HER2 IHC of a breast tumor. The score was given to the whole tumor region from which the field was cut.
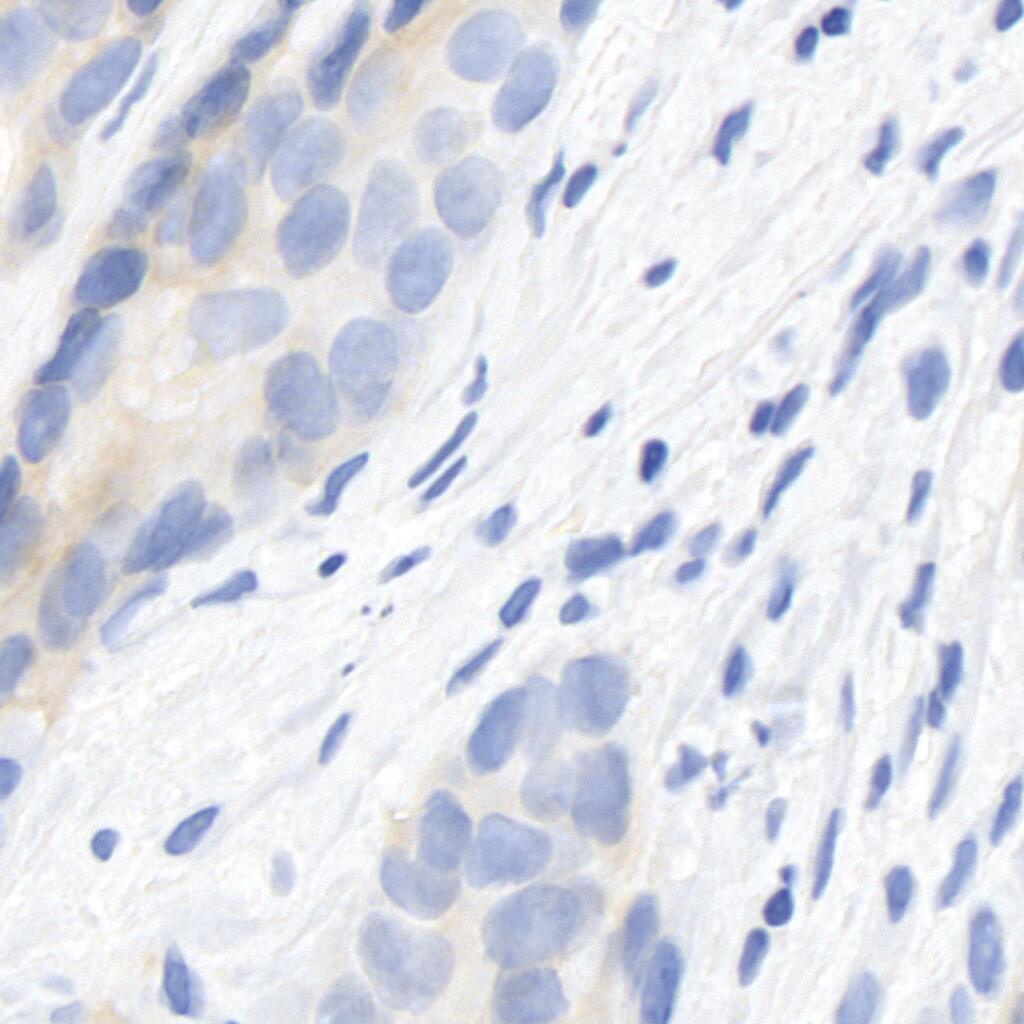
IHC score of the tumor region: 1+
Interpretation: negative